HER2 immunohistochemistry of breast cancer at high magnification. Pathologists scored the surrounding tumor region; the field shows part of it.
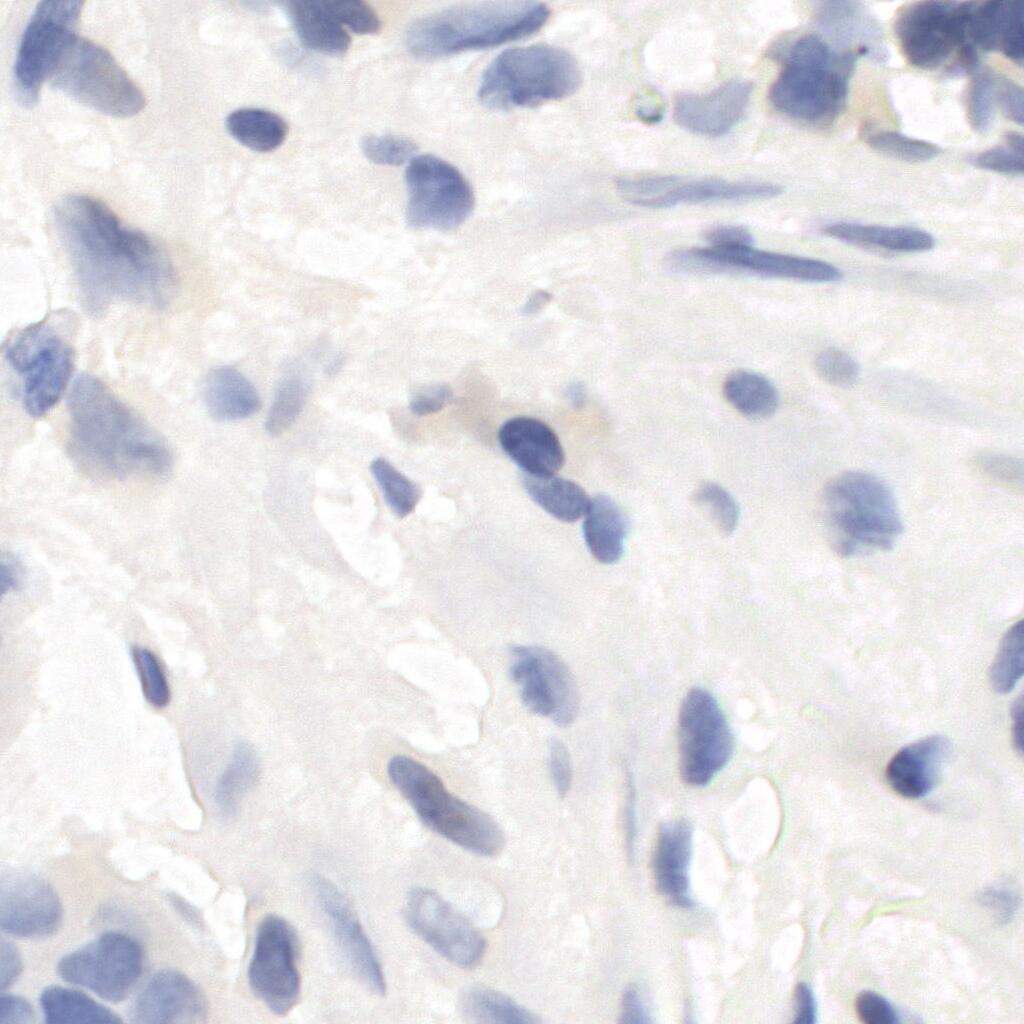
The region is negative for HER2 by immunohistochemistry (score 0). One field does not decide a patient's score, which is read over all tumor cells in the specimen.